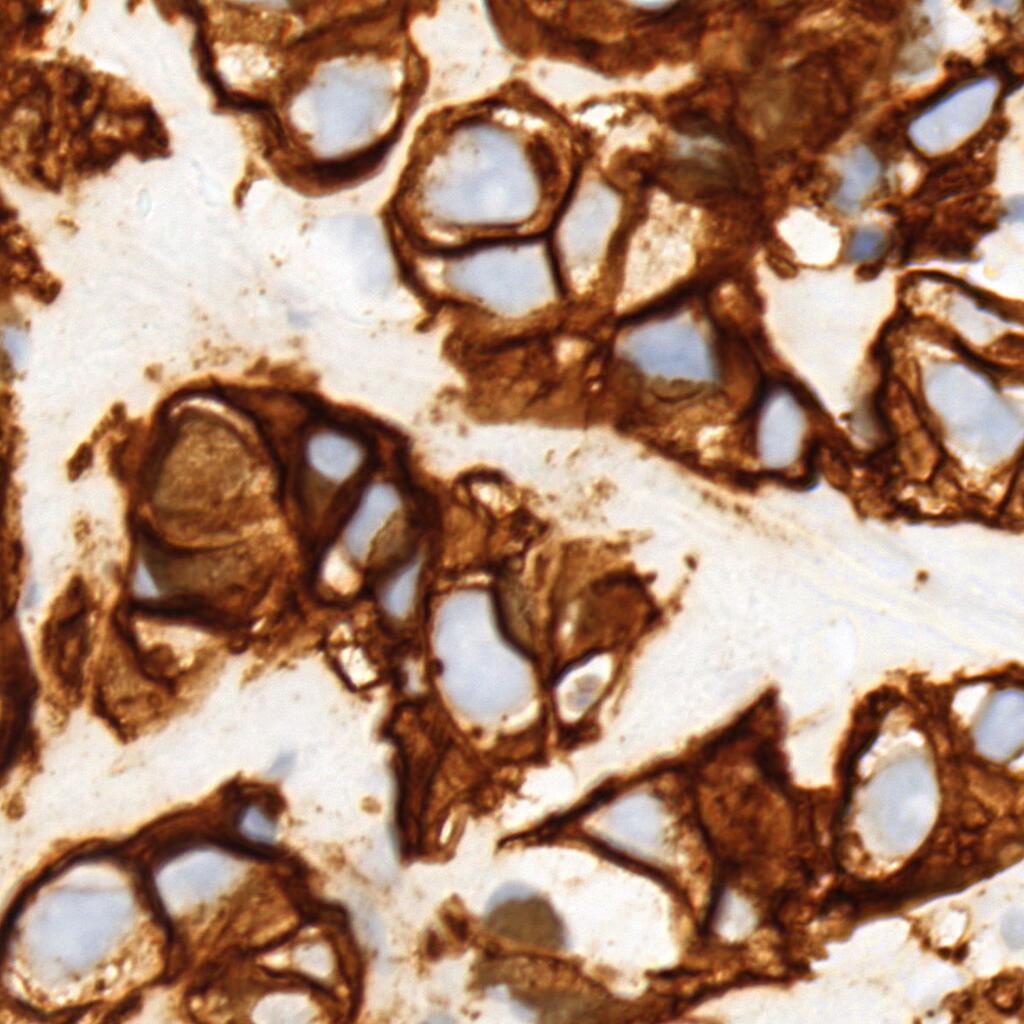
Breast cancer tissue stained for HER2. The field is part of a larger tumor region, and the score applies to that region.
Region's HER2 IHC score: 3+
Interpretation: positive